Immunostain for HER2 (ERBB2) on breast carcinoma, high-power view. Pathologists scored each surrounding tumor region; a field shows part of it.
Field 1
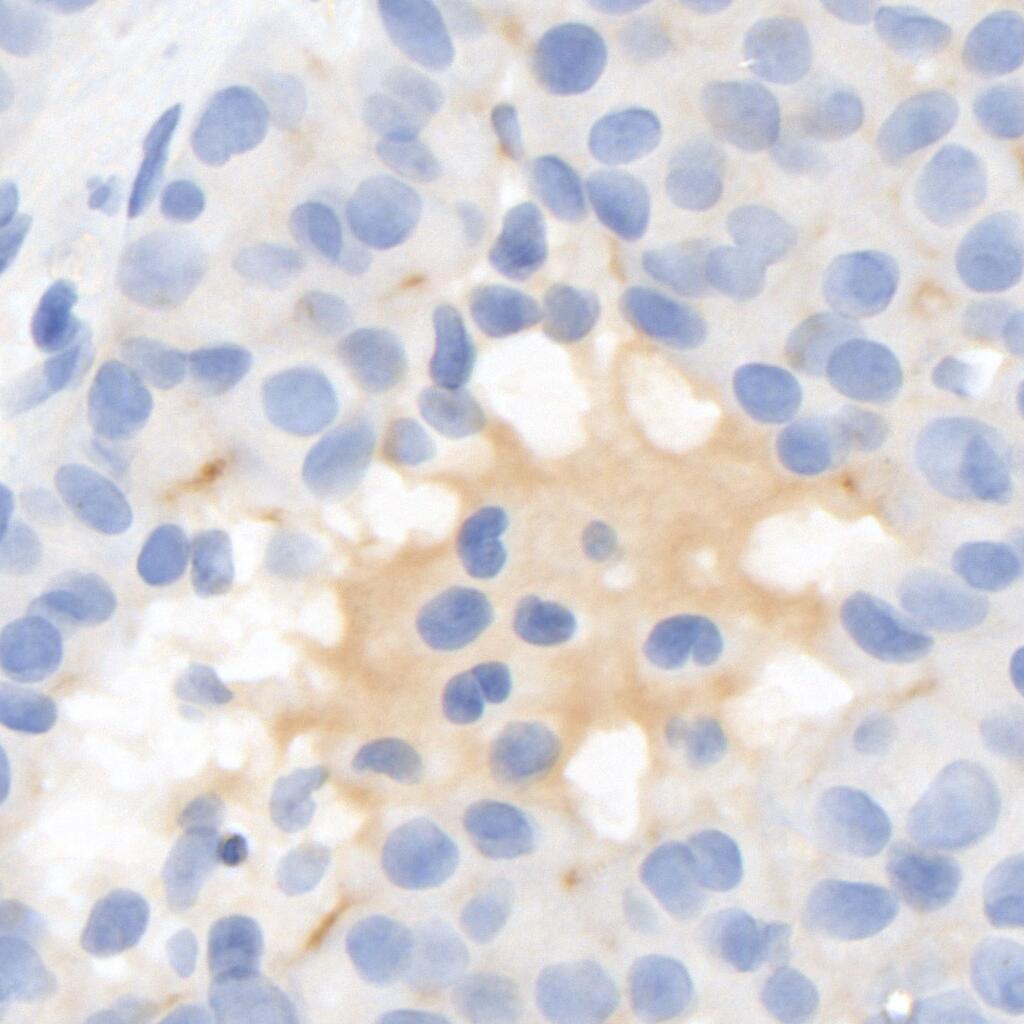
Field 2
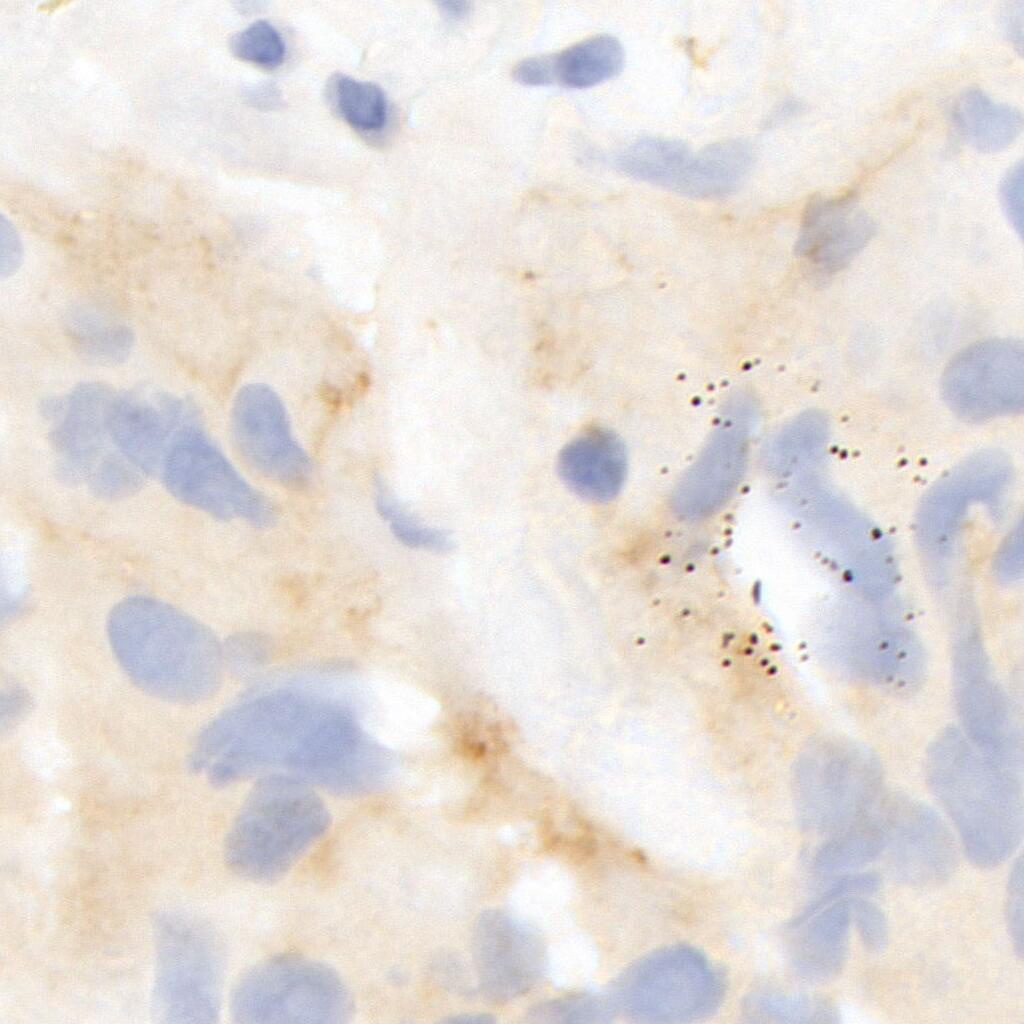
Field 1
The region is negative for HER2 by immunohistochemistry (score 0).
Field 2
The region scores 1+, which is negative.